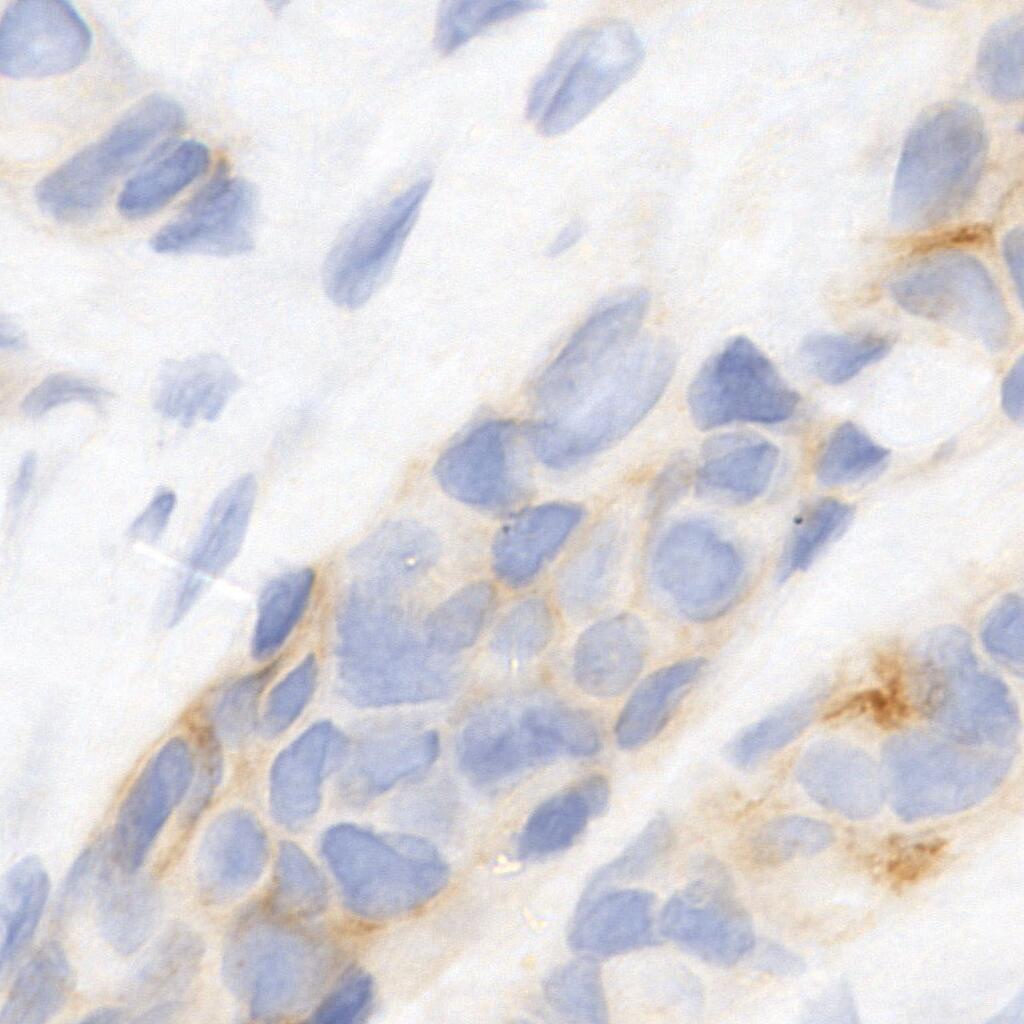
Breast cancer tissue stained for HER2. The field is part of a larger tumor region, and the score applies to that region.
Region's HER2 IHC score: 1+, negative.